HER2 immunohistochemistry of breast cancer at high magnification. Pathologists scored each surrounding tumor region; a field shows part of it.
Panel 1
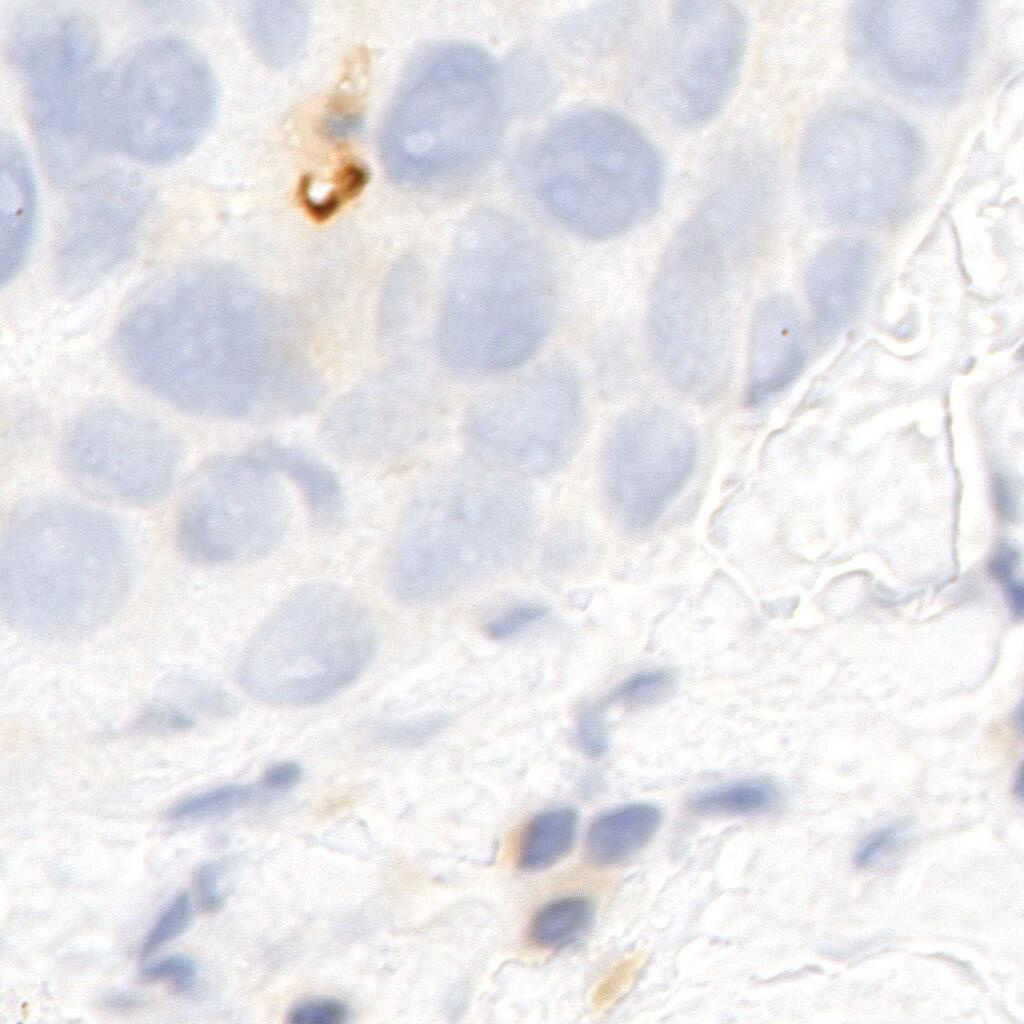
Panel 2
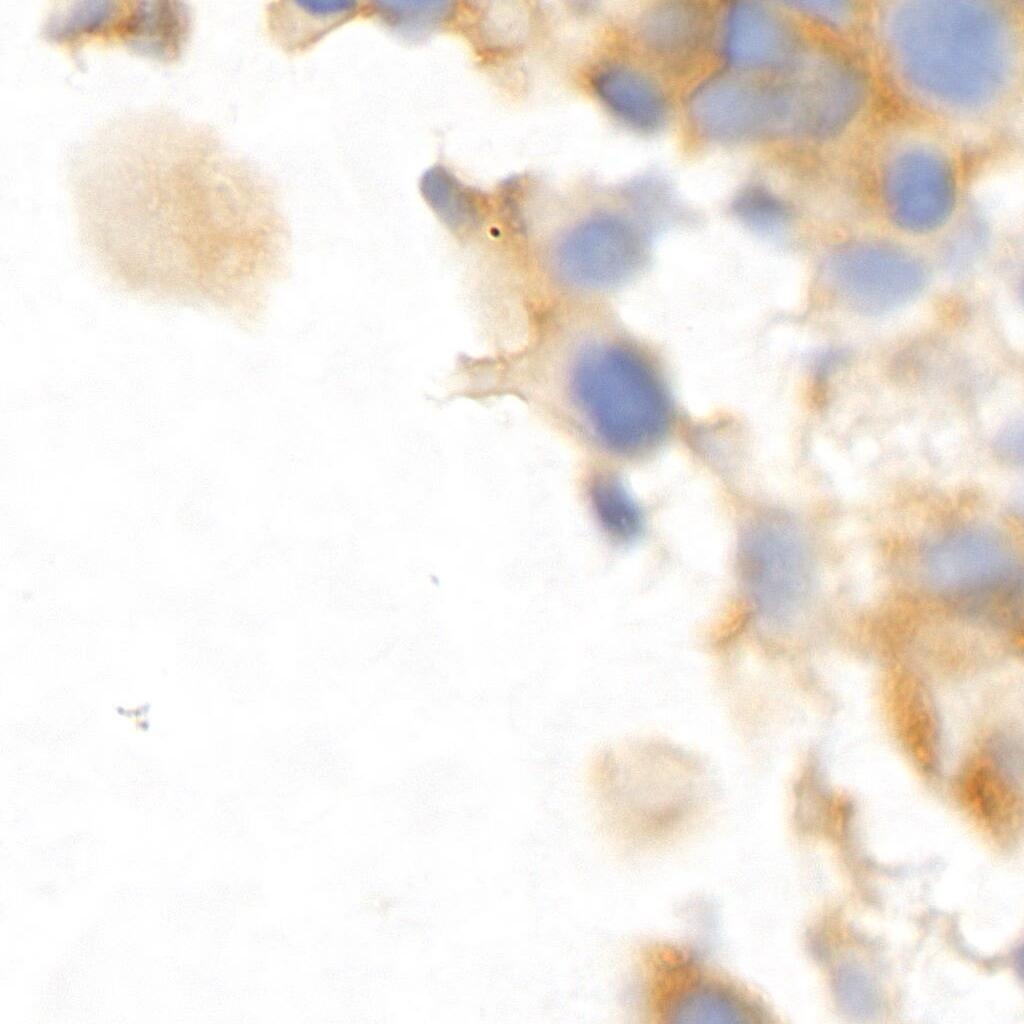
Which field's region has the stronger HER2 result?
The region of Panel 2 (2+) scores higher than the region of Panel 1 (0).
Panel 1: negative.
Panel 2: equivocal.